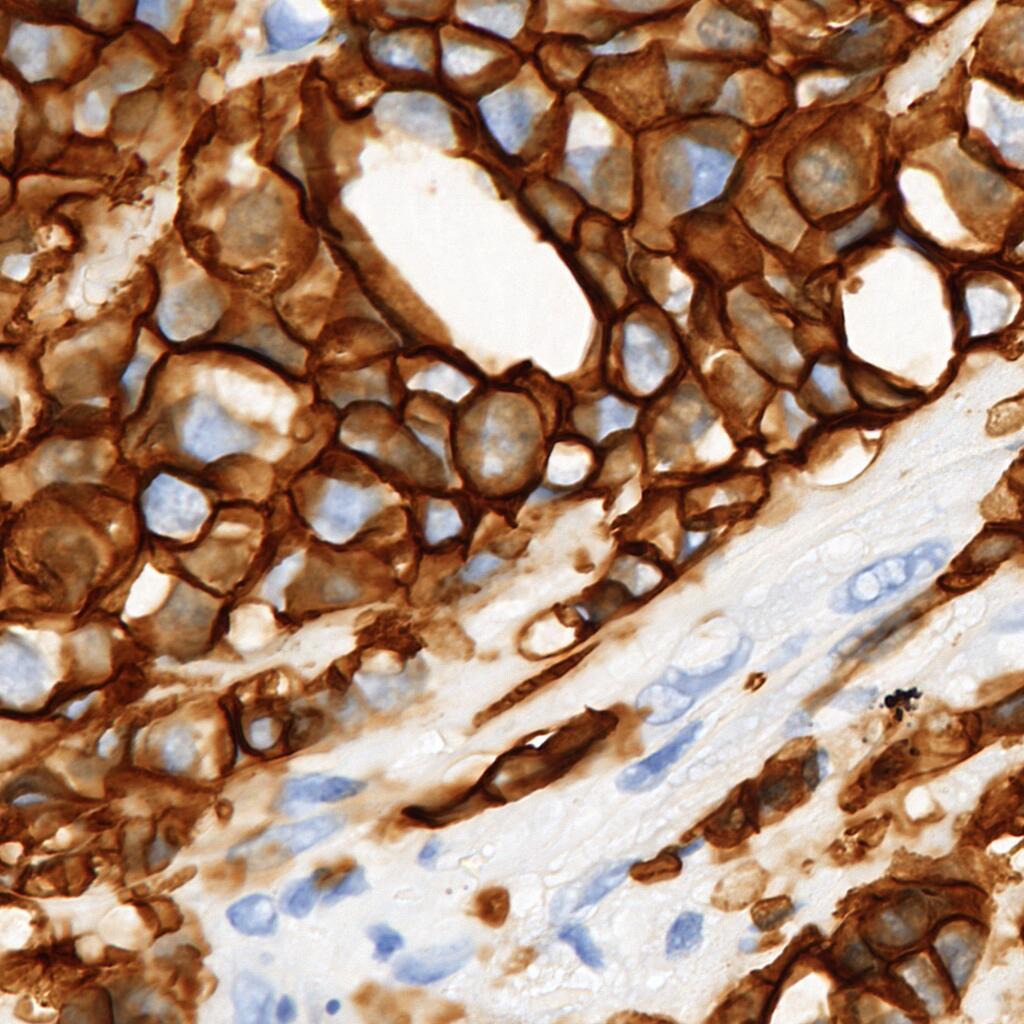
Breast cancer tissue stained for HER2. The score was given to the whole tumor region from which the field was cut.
IHC score of the tumor region: 3+, positive.